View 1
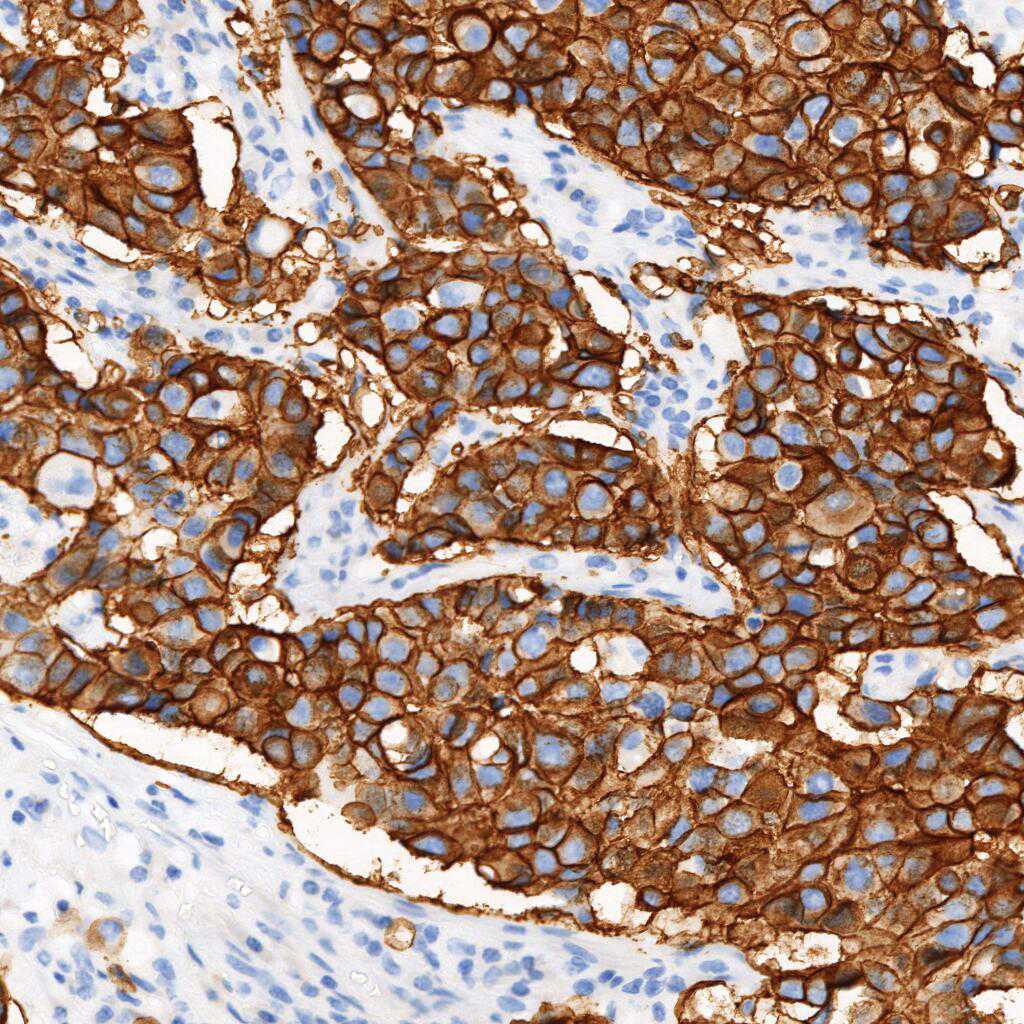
HER2 IHC of a breast tumor.
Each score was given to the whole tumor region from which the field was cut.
Region's HER2 IHC score: 3+
Interpretation: positive
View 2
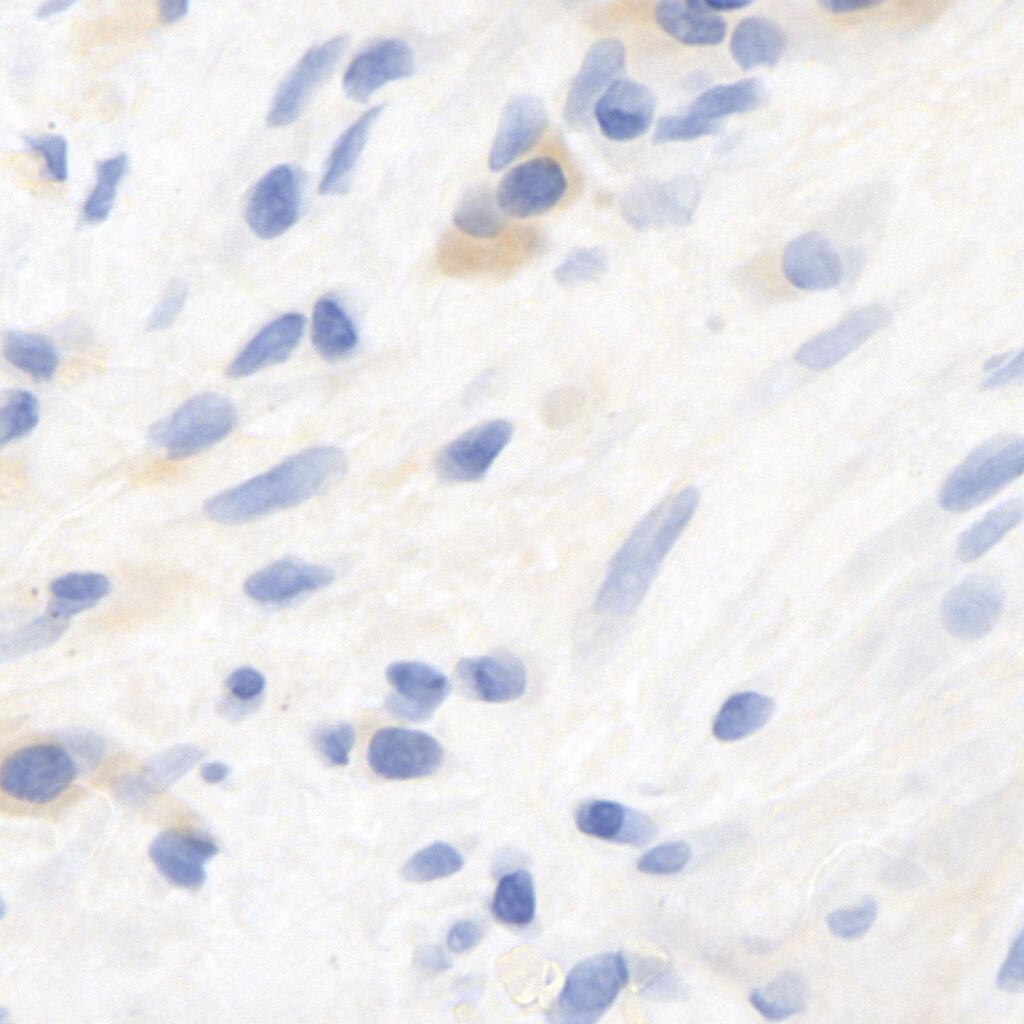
Region's HER2 IHC score: 0
Interpretation: negative